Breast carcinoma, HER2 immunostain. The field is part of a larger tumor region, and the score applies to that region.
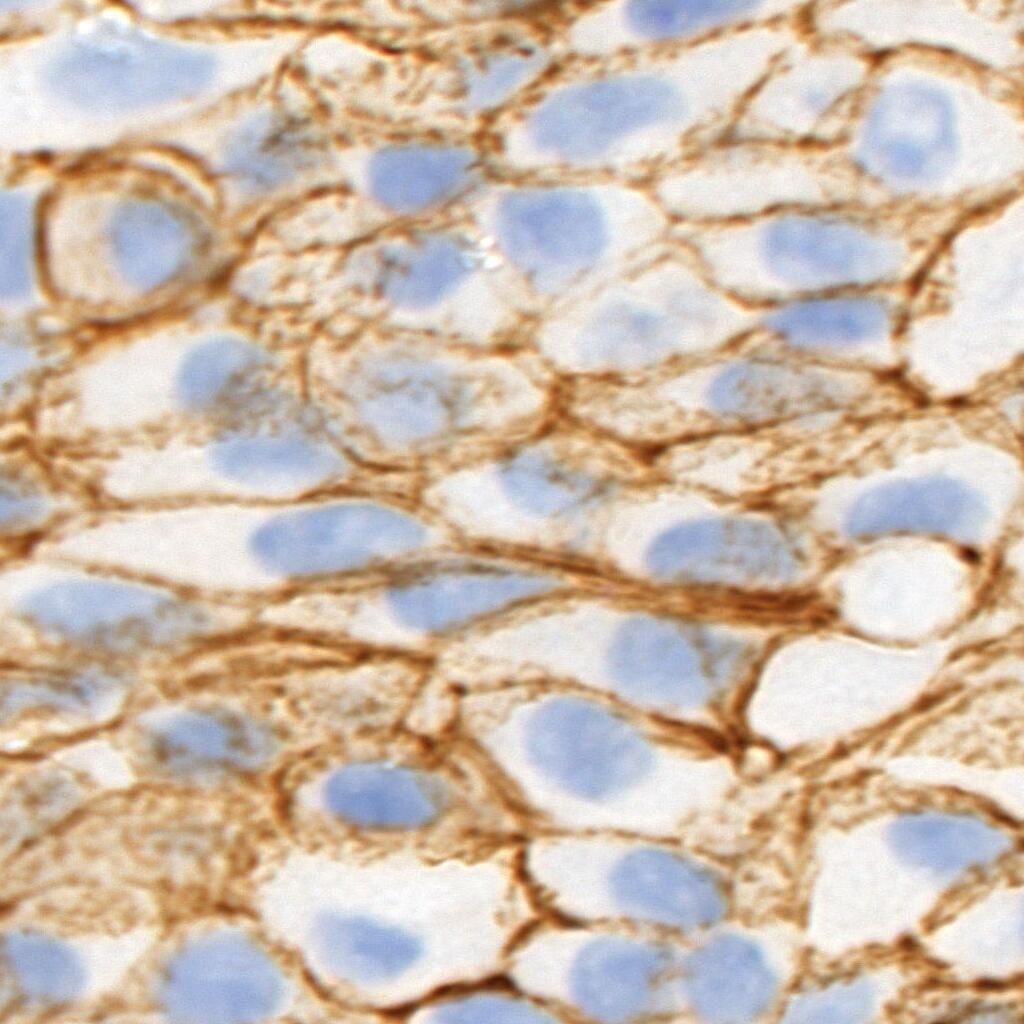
IHC score of the tumor region: 2+ (equivocal). One field does not decide a patient's score, which is read over all tumor cells in the specimen.